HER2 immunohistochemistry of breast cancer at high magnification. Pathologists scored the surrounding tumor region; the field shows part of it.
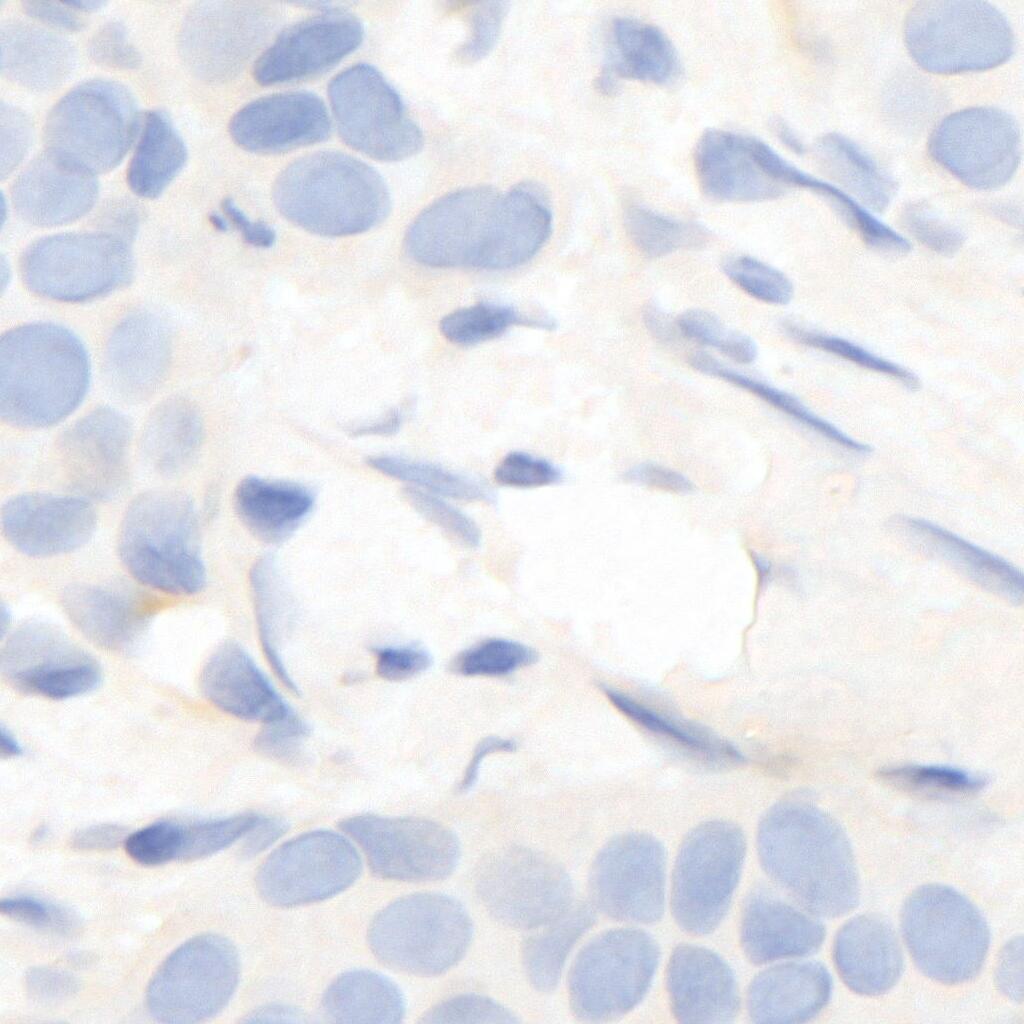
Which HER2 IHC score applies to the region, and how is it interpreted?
HER2 score of the region: 0 (negative).